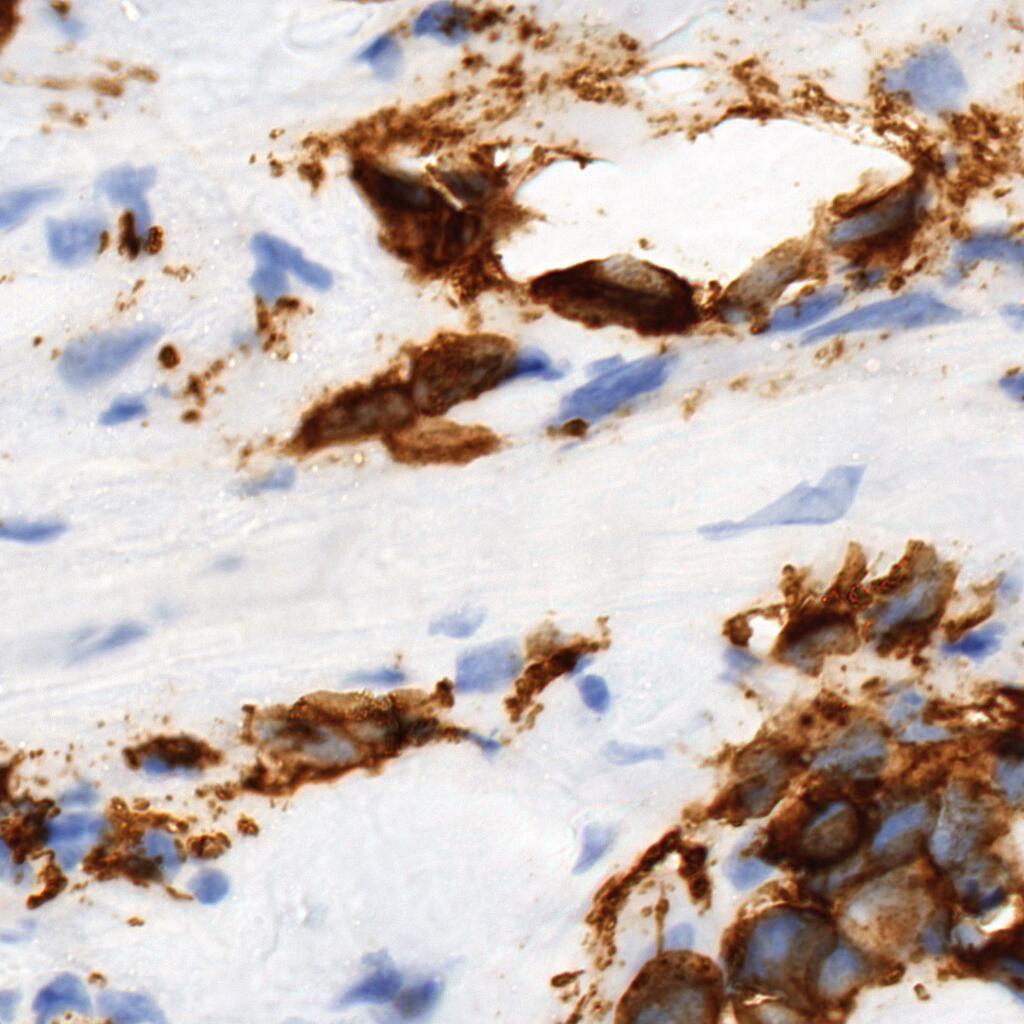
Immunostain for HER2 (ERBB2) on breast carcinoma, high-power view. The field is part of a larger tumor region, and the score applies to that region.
Region's HER2 IHC score: 3+
Interpretation: positive